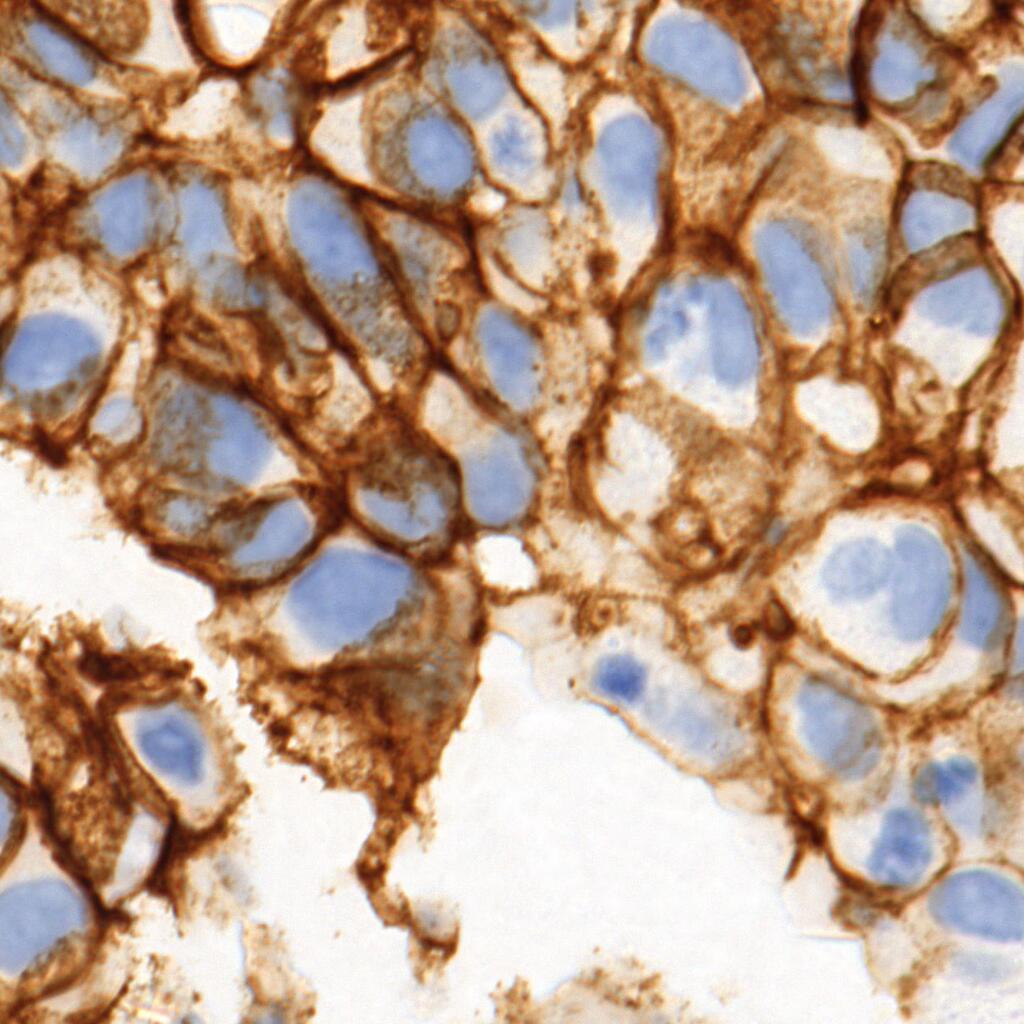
Breast cancer tissue stained for HER2.
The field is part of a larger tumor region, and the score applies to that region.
HER2 score of the region: 3+ (positive). One field does not decide a patient's score, which is read over all tumor cells in the specimen.